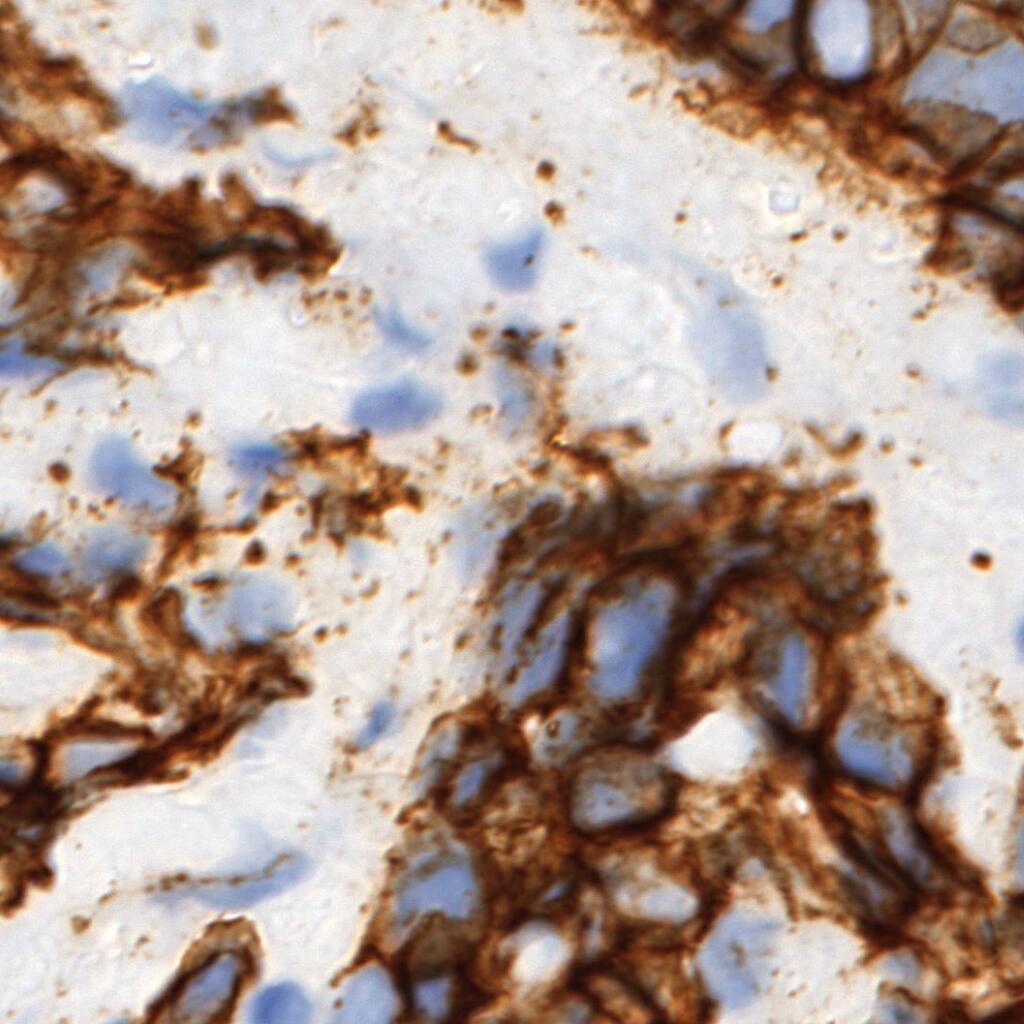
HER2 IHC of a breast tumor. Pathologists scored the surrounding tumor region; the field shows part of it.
IHC score of the tumor region: 3+
Interpretation: positive